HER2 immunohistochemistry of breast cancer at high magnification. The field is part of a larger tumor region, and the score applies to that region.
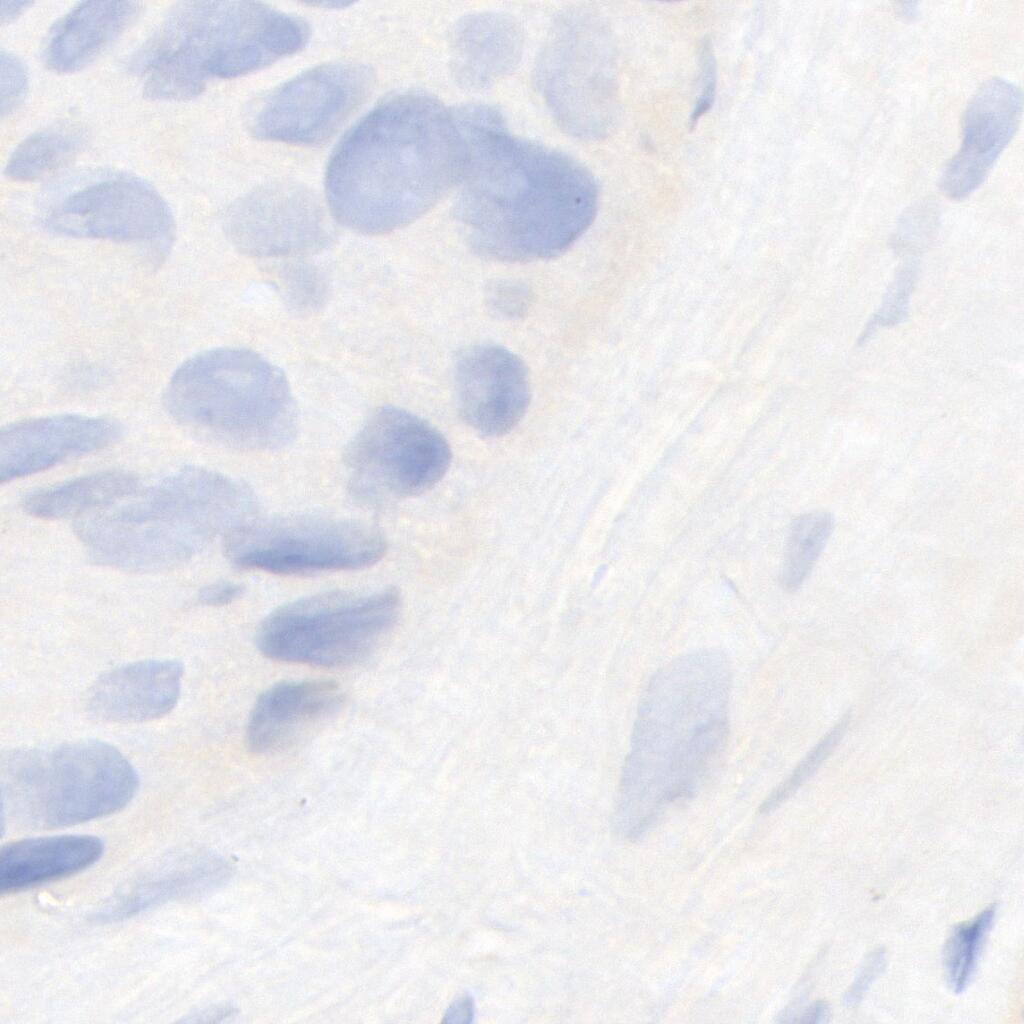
HER2 score of the region: 0
Interpretation: negative